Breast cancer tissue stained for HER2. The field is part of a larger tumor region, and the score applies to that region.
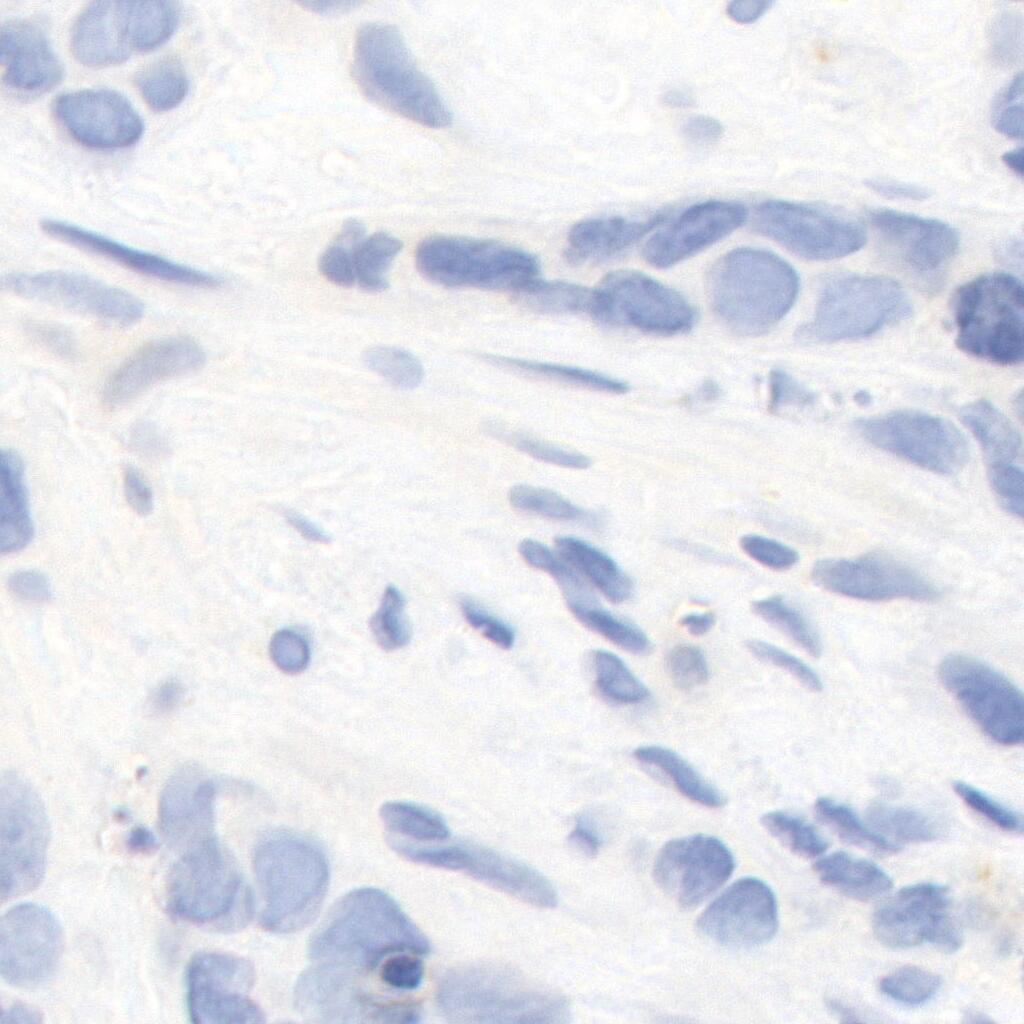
IHC score of the tumor region: 0
Interpretation: negative